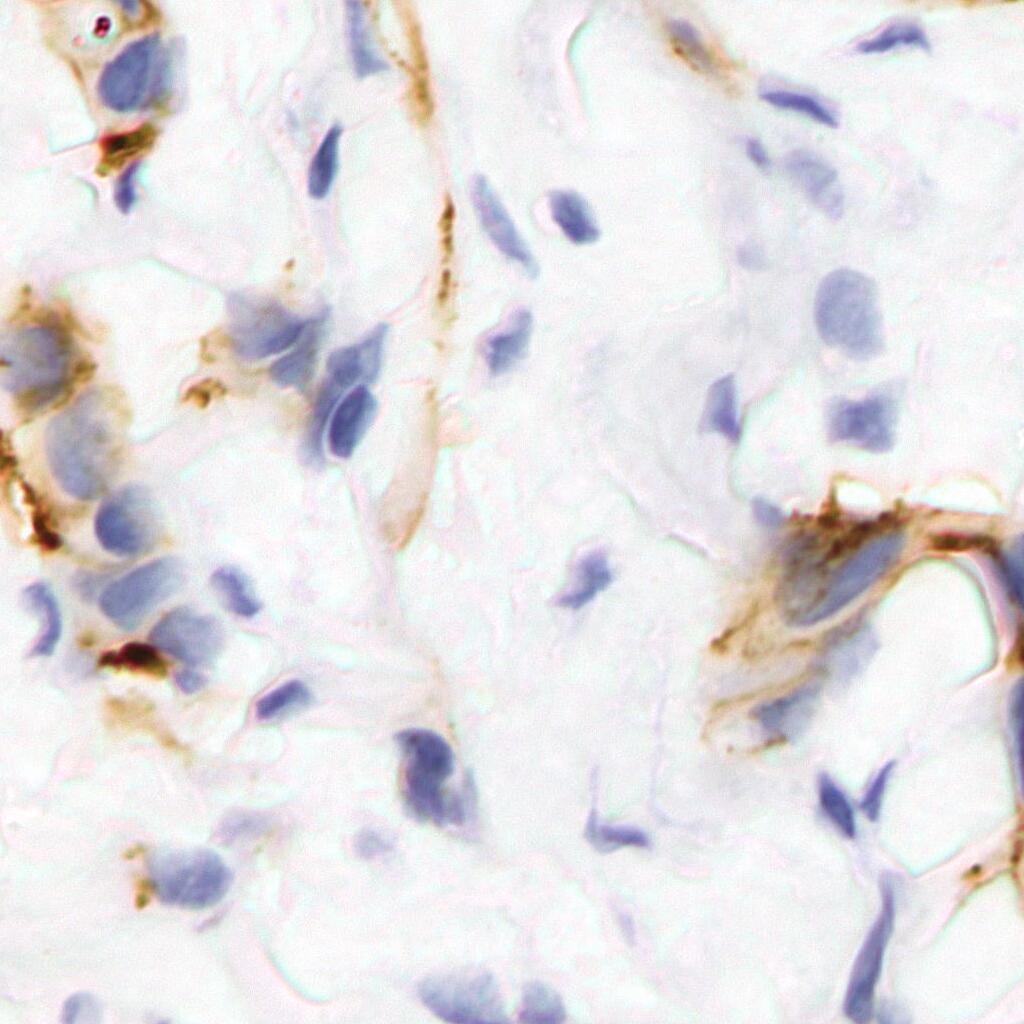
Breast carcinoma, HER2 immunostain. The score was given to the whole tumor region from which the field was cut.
Region's HER2 IHC score: 1+, negative. One field does not decide a patient's score, which is read over all tumor cells in the specimen.